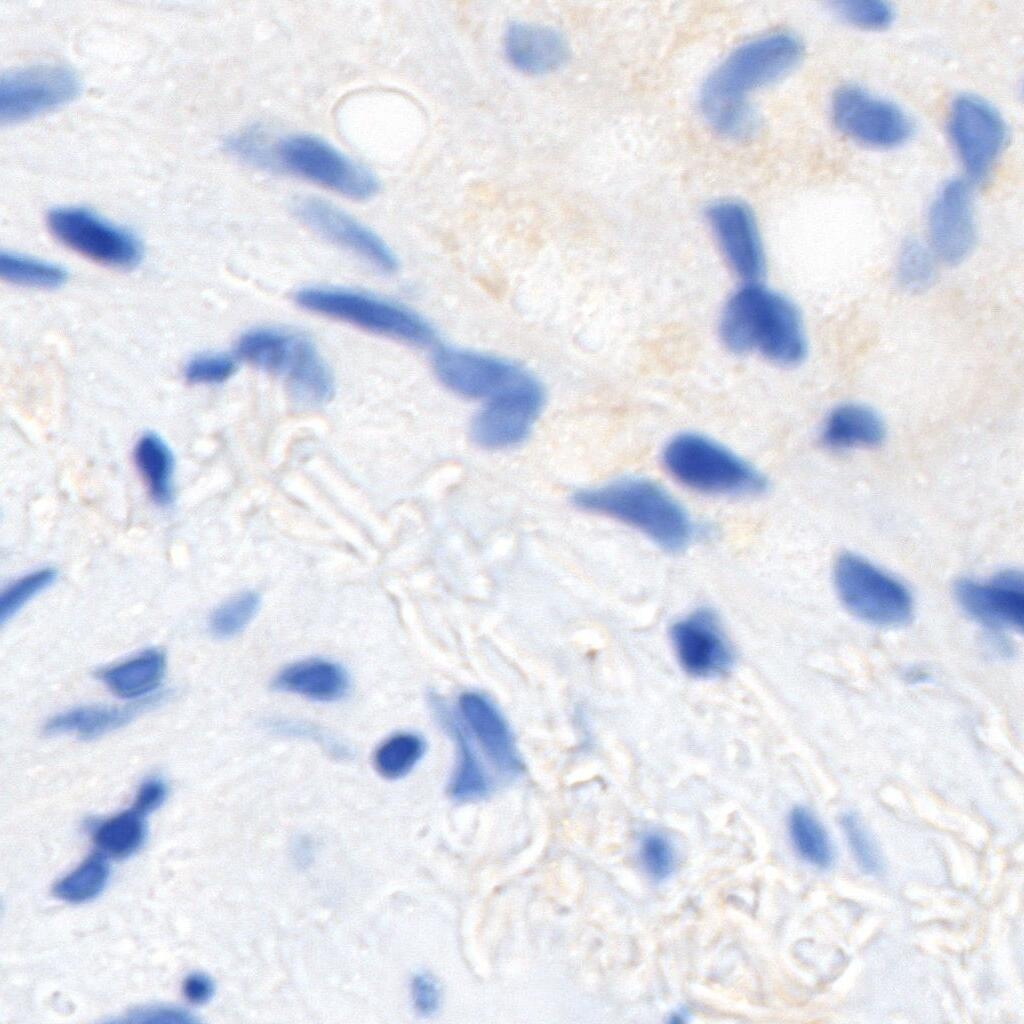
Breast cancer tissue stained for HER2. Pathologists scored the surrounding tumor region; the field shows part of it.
IHC score of the tumor region: 0
Interpretation: negative